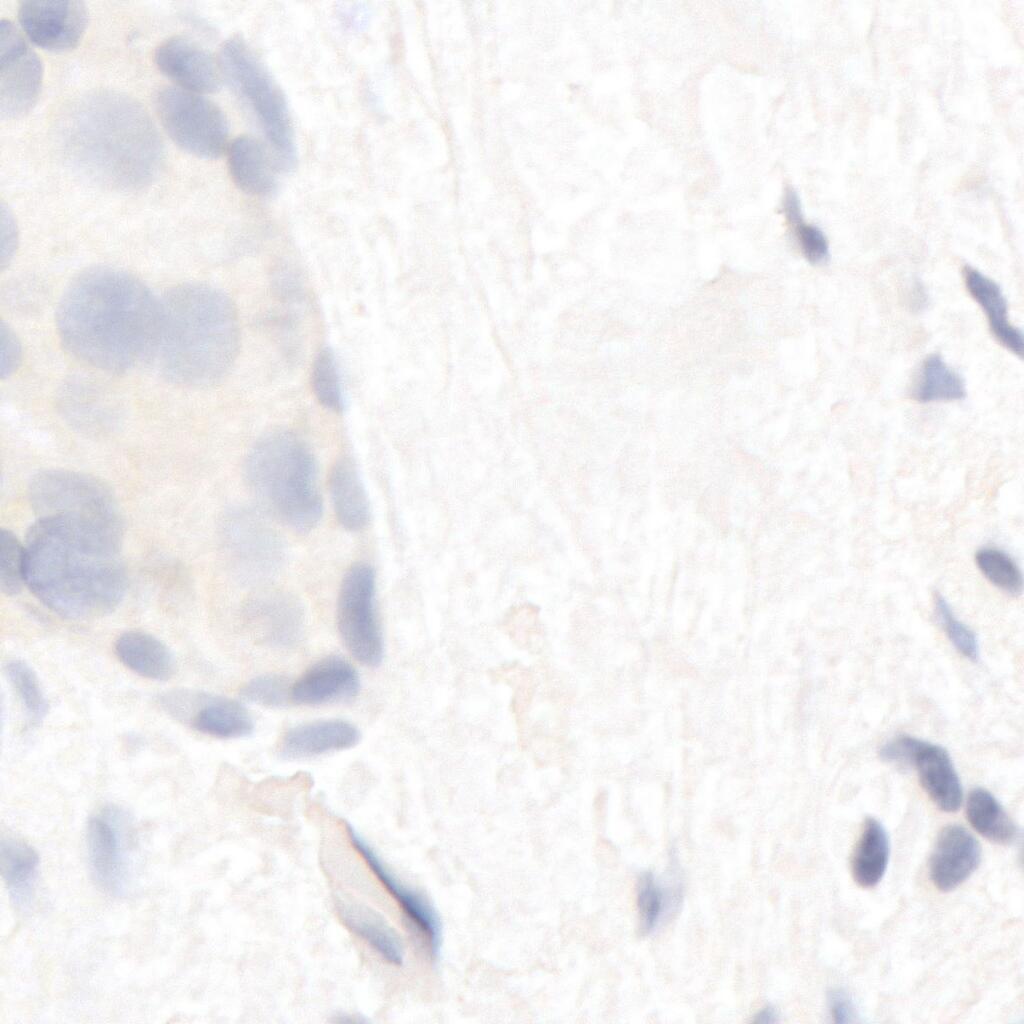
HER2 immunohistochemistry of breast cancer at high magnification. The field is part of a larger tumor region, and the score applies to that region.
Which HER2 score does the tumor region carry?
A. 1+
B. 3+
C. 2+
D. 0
D. 0